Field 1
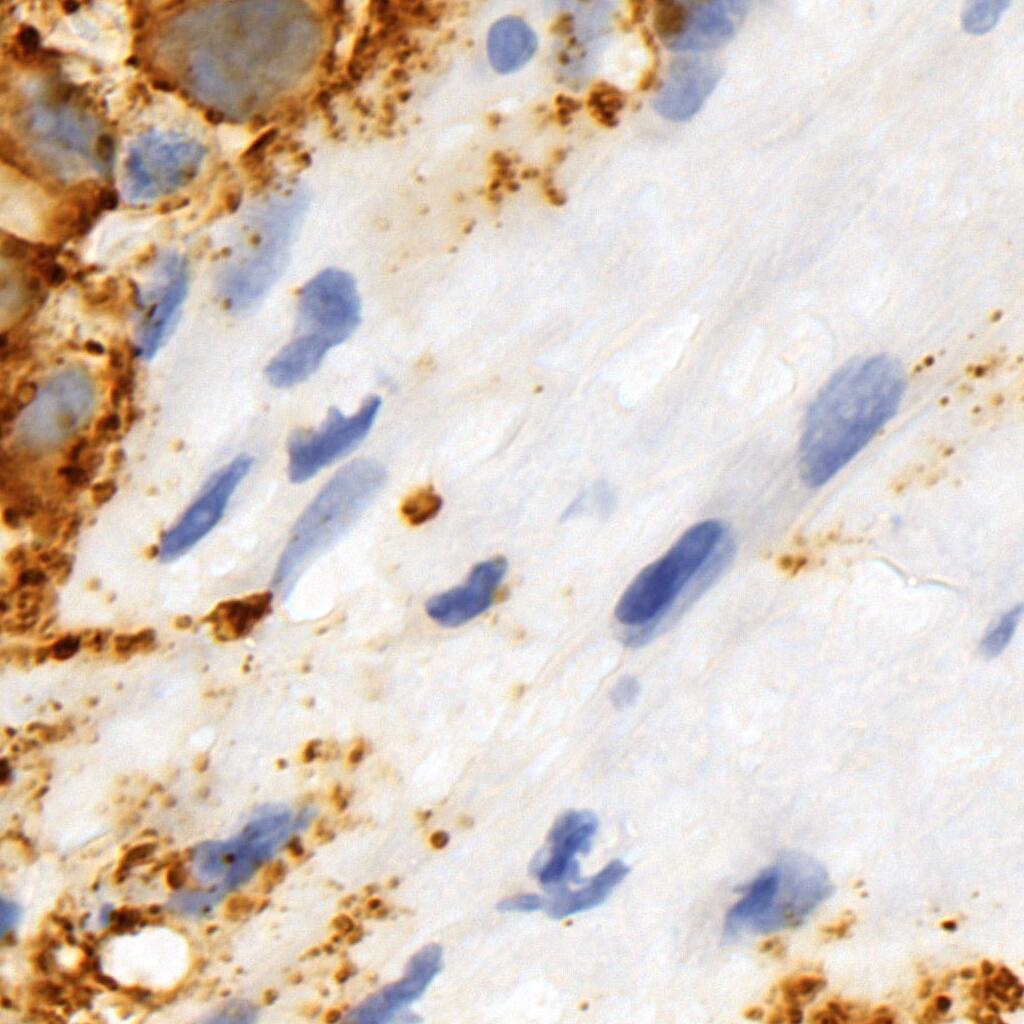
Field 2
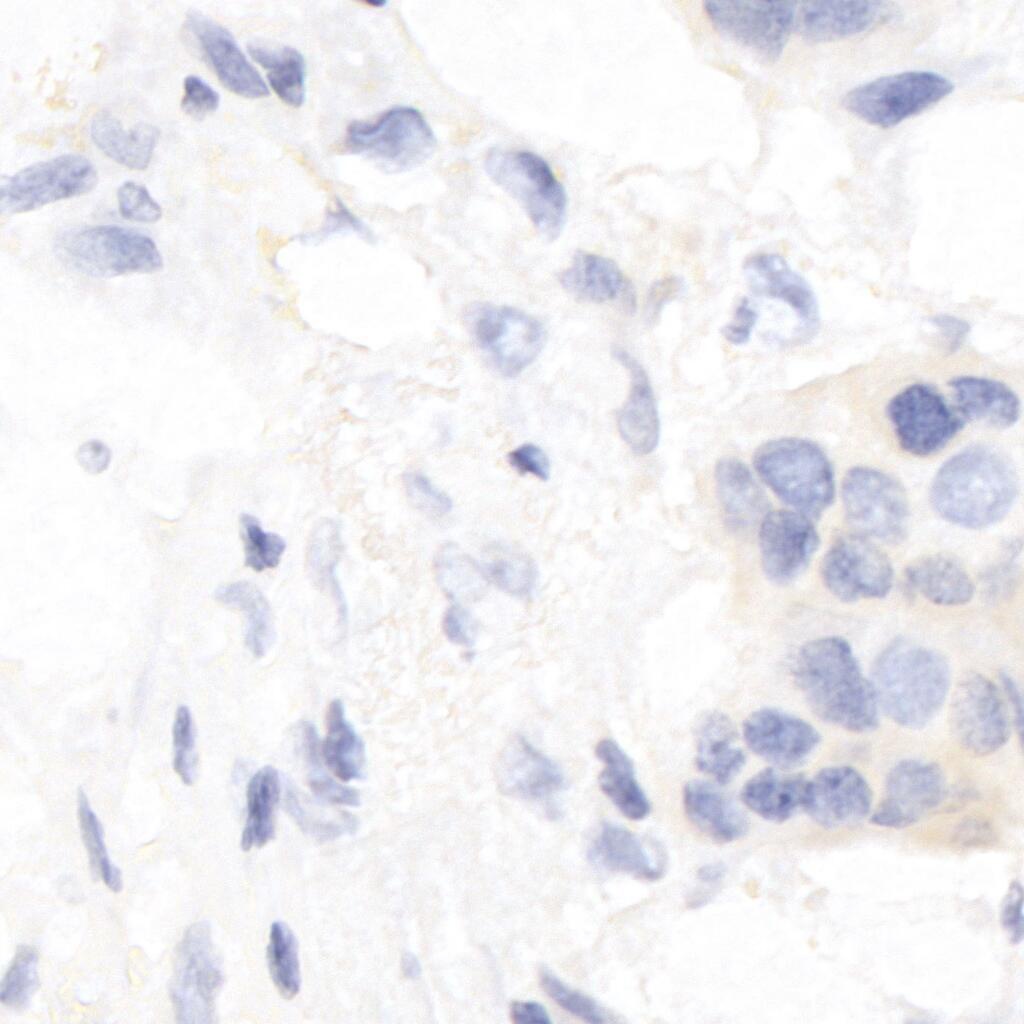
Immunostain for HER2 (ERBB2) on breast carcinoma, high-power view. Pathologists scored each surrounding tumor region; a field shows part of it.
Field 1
The region is positive for HER2 by immunohistochemistry (score 3+).
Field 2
IHC score of the tumor region: 0, negative.